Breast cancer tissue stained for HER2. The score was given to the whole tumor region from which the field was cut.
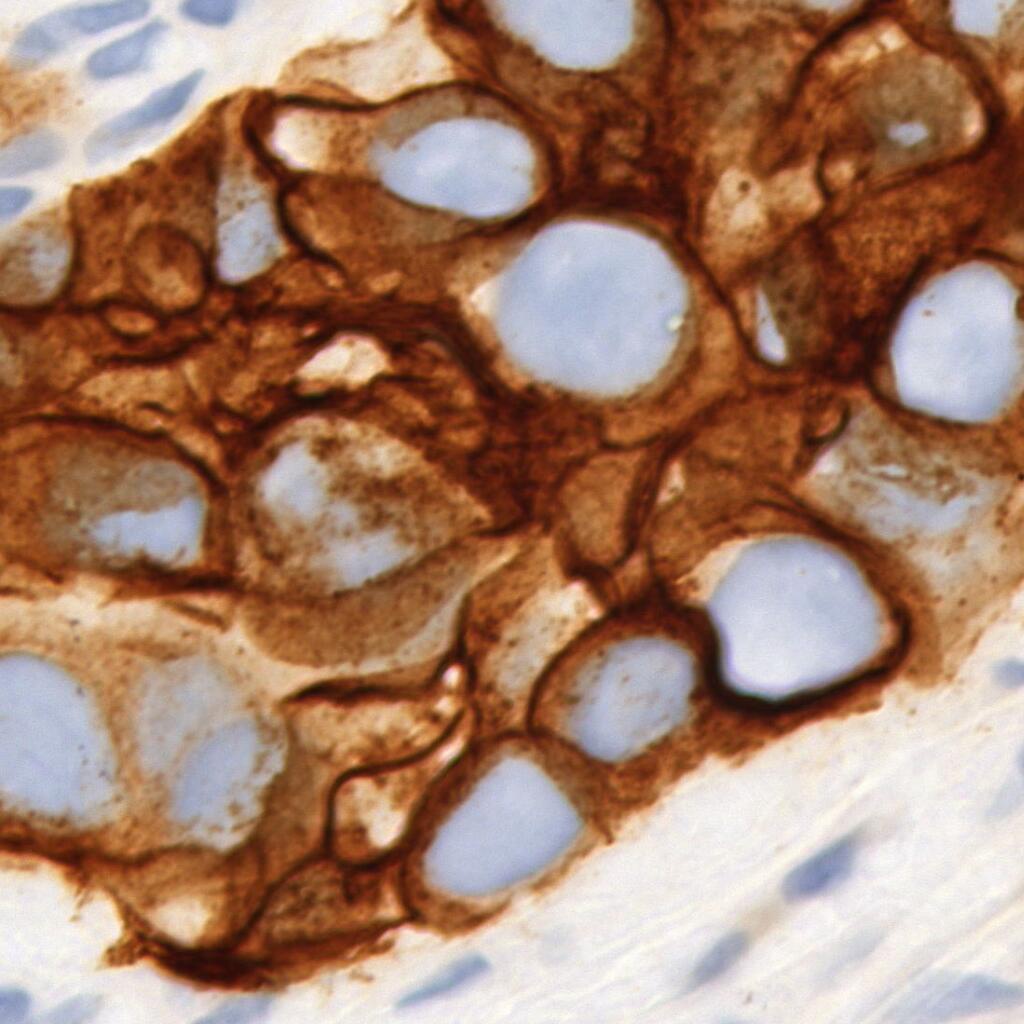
The region is positive for HER2 by immunohistochemistry (score 3+).